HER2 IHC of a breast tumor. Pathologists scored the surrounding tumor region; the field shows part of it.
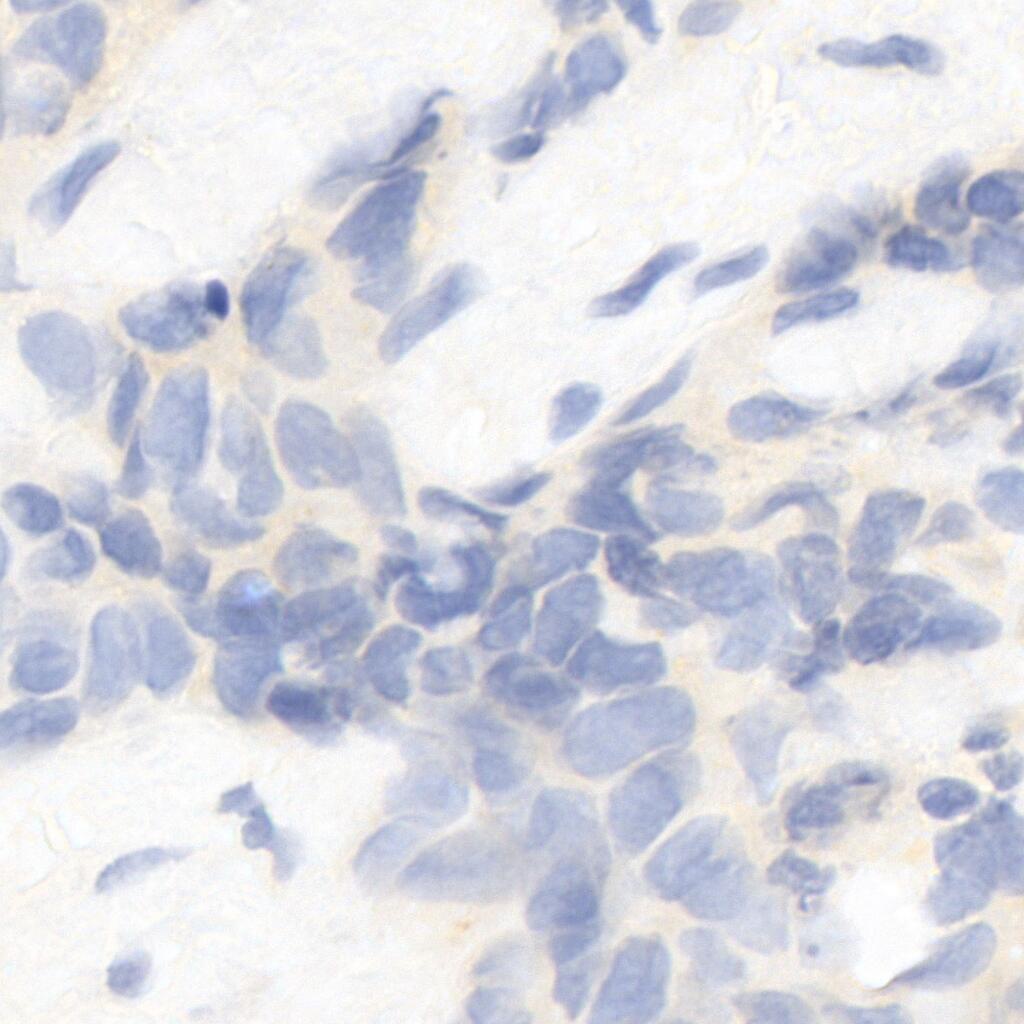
IHC score of the tumor region: 0 (negative).